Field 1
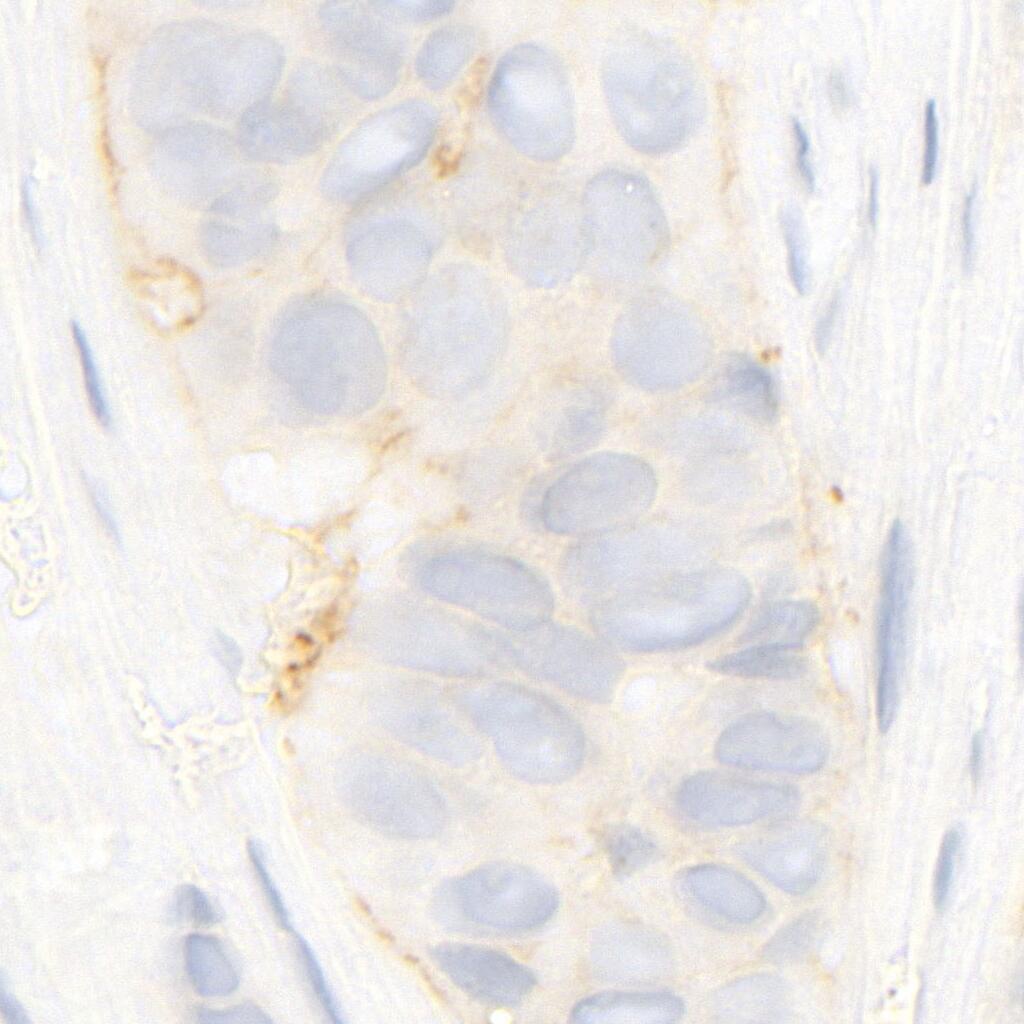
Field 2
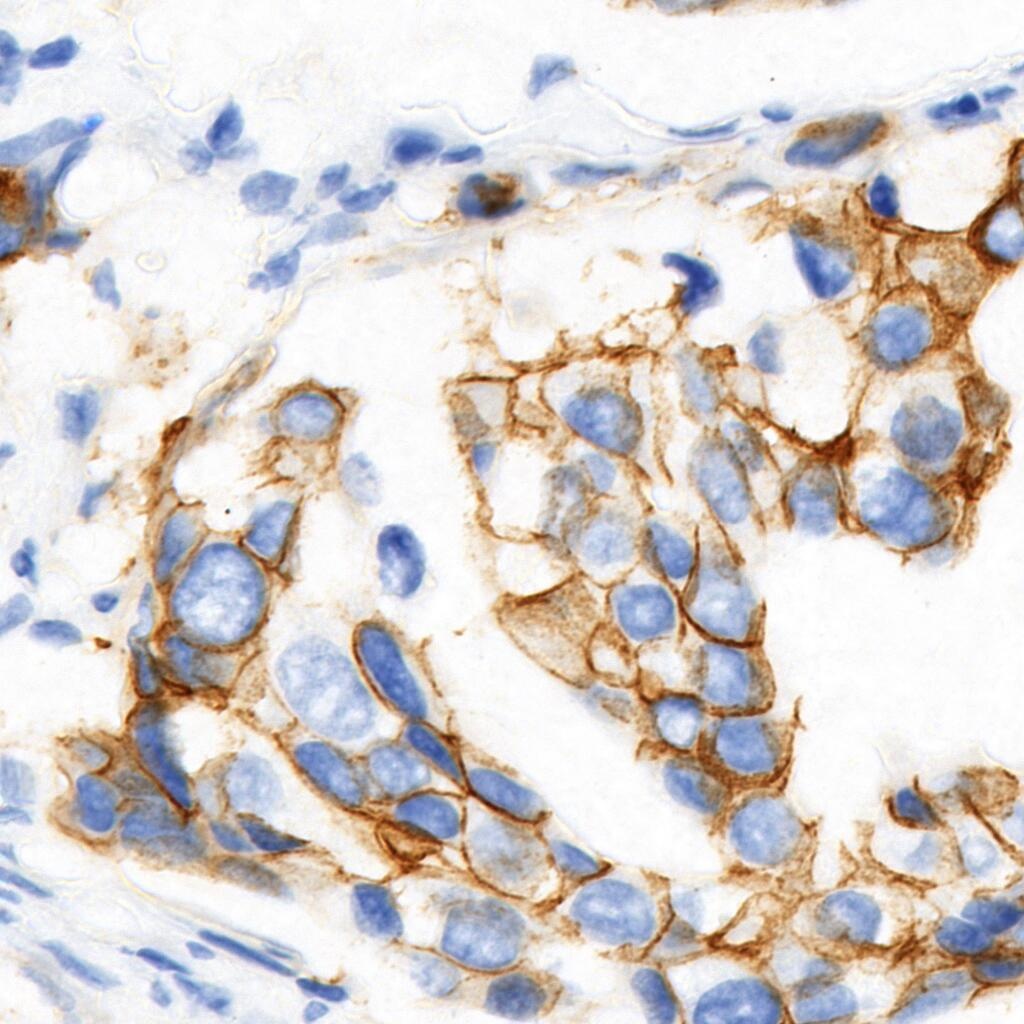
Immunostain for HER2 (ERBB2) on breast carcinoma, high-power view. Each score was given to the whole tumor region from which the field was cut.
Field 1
IHC score of the tumor region: 0
Interpretation: negative
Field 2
IHC score of the tumor region: 2+
Interpretation: equivocal